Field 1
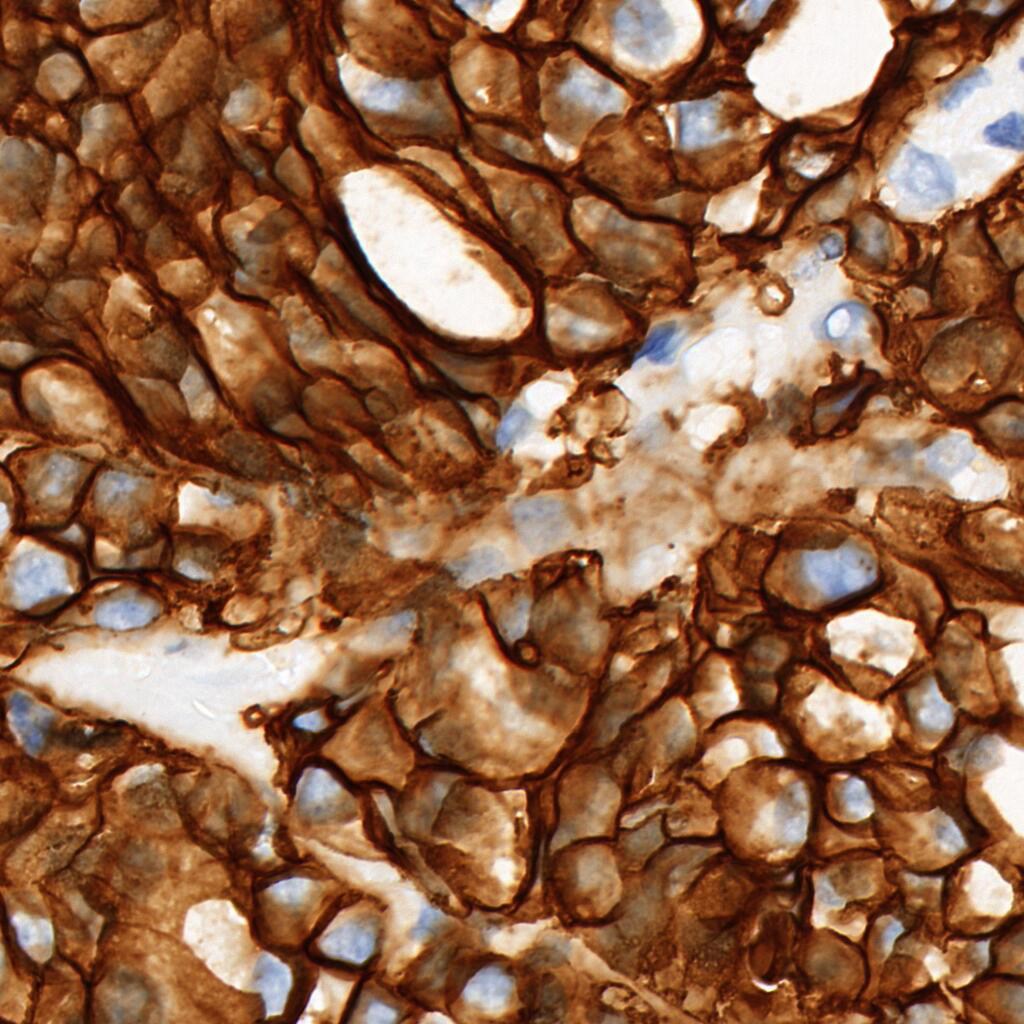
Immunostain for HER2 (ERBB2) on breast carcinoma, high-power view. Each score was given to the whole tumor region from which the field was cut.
IHC score of the tumor region: 3+, positive. This score means strong, complete circumferential membrane staining in more than 10% of tumor cells.
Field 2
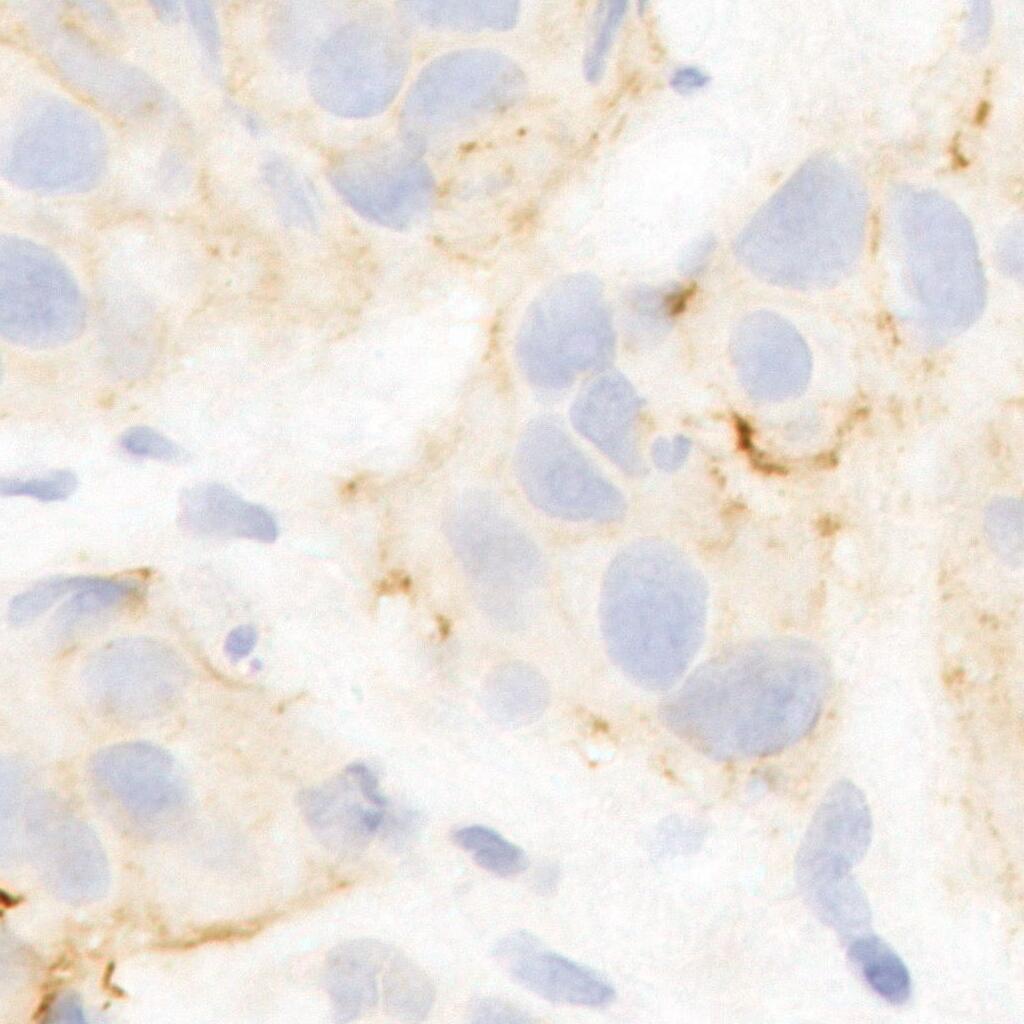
The region scores 1+, a score defined as faint or weak, incomplete membrane staining. The result is negative.
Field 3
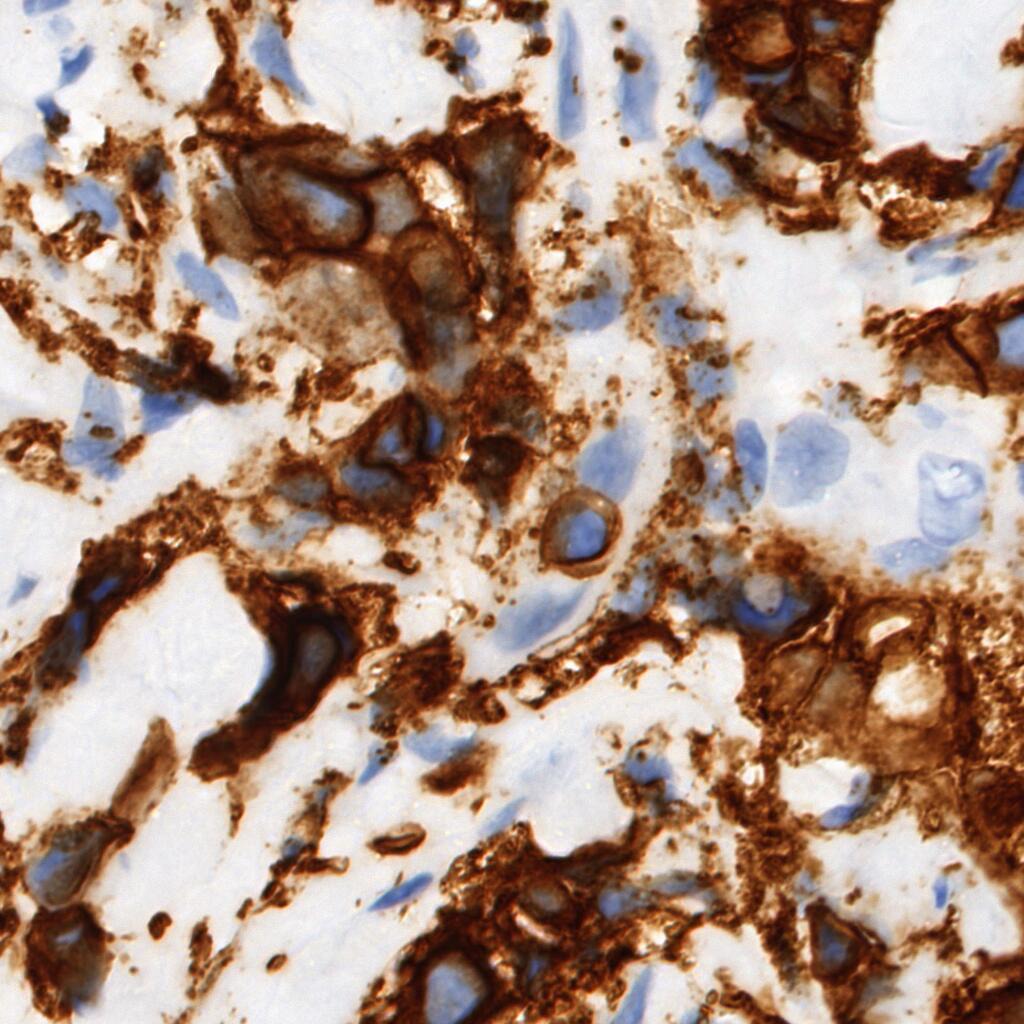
The region is positive for HER2 by immunohistochemistry (score 3+).